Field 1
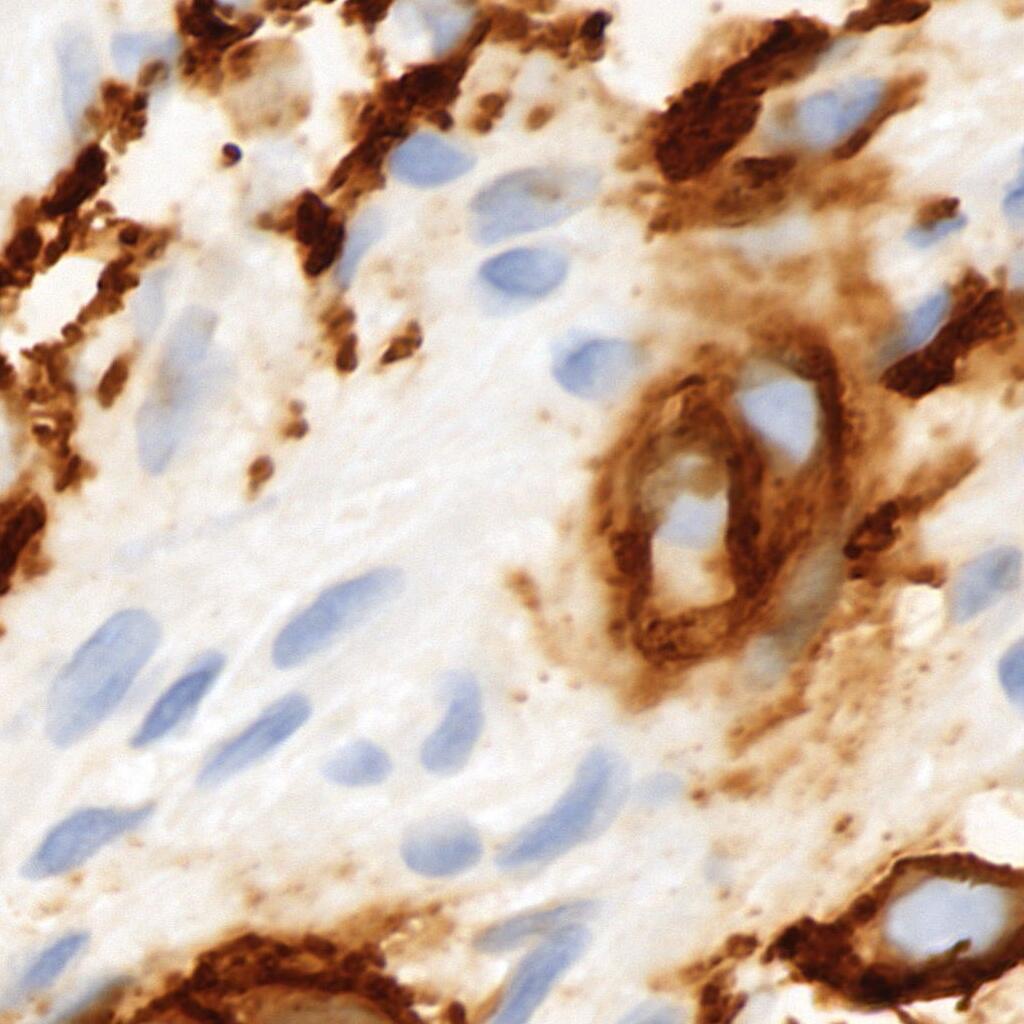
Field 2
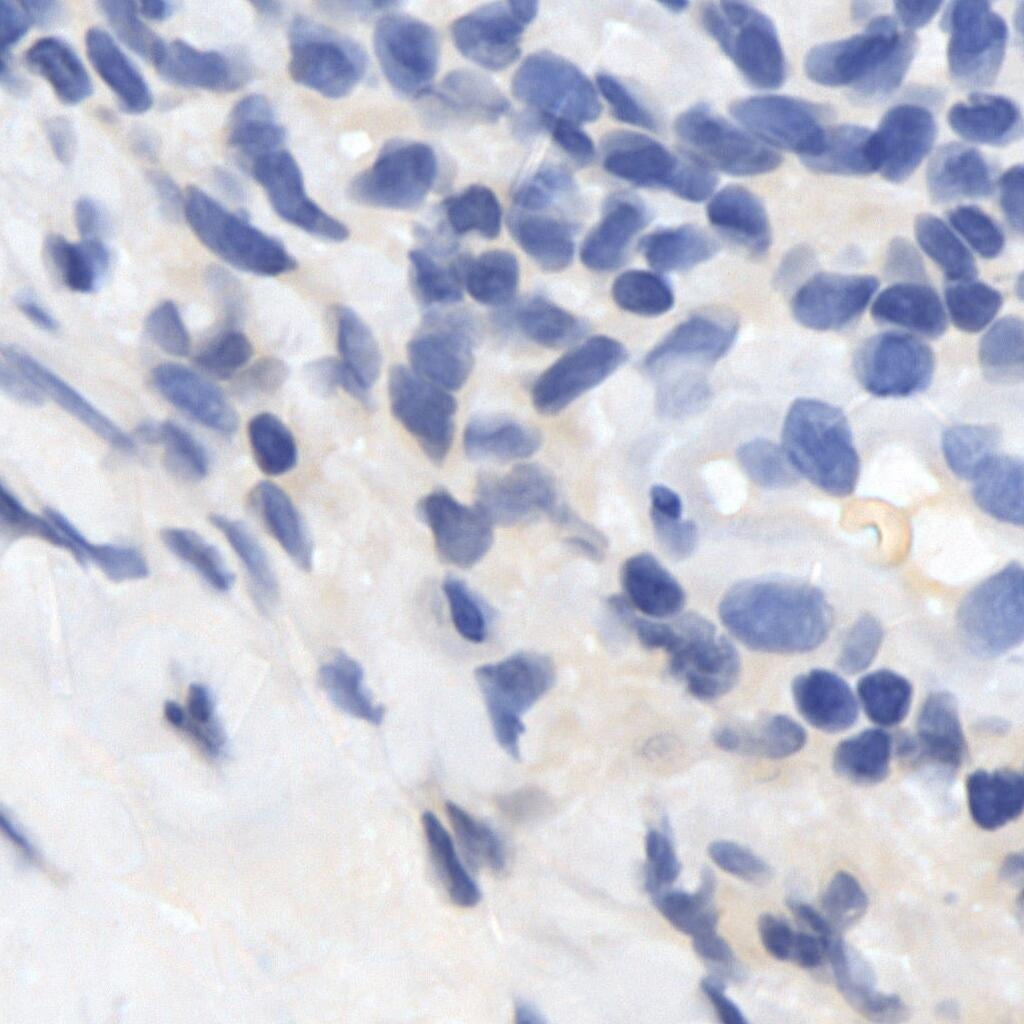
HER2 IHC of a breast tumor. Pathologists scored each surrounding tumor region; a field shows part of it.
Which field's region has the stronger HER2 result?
The region of Field 1 (3+) scores higher than the region of Field 2 (0).
Field 1: positive.
Field 2: negative.